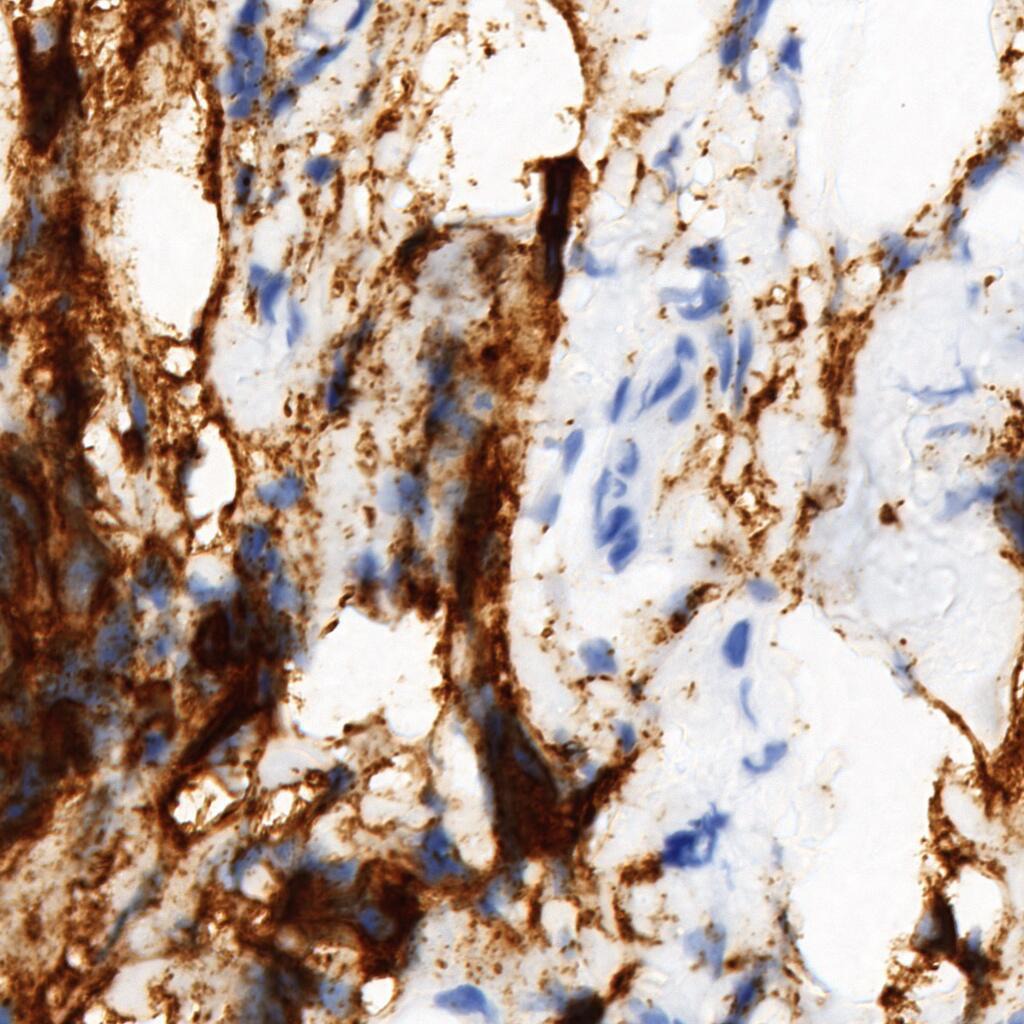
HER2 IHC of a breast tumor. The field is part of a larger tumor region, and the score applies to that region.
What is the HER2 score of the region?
HER2 score of the region: 3+ (positive).